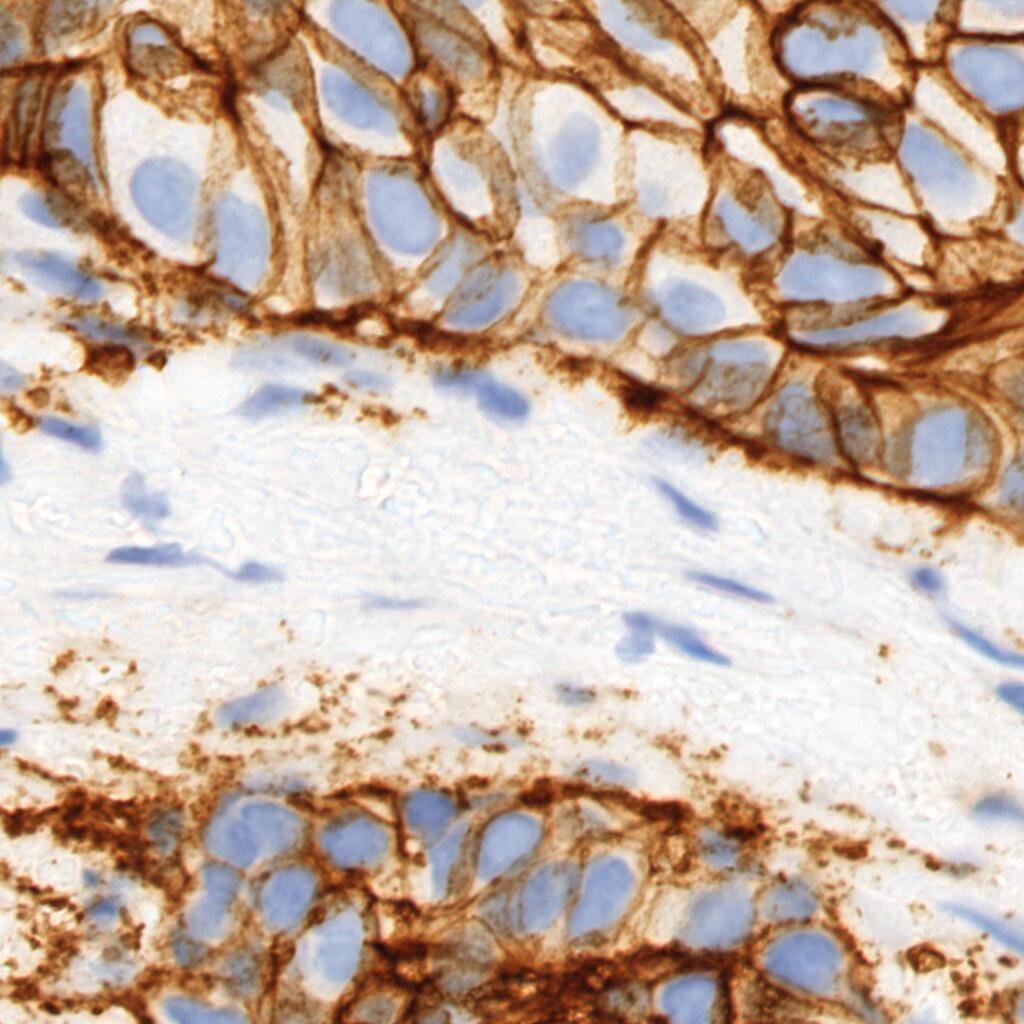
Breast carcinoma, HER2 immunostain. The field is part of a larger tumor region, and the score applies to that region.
Region's HER2 IHC score: 3+
Interpretation: positive